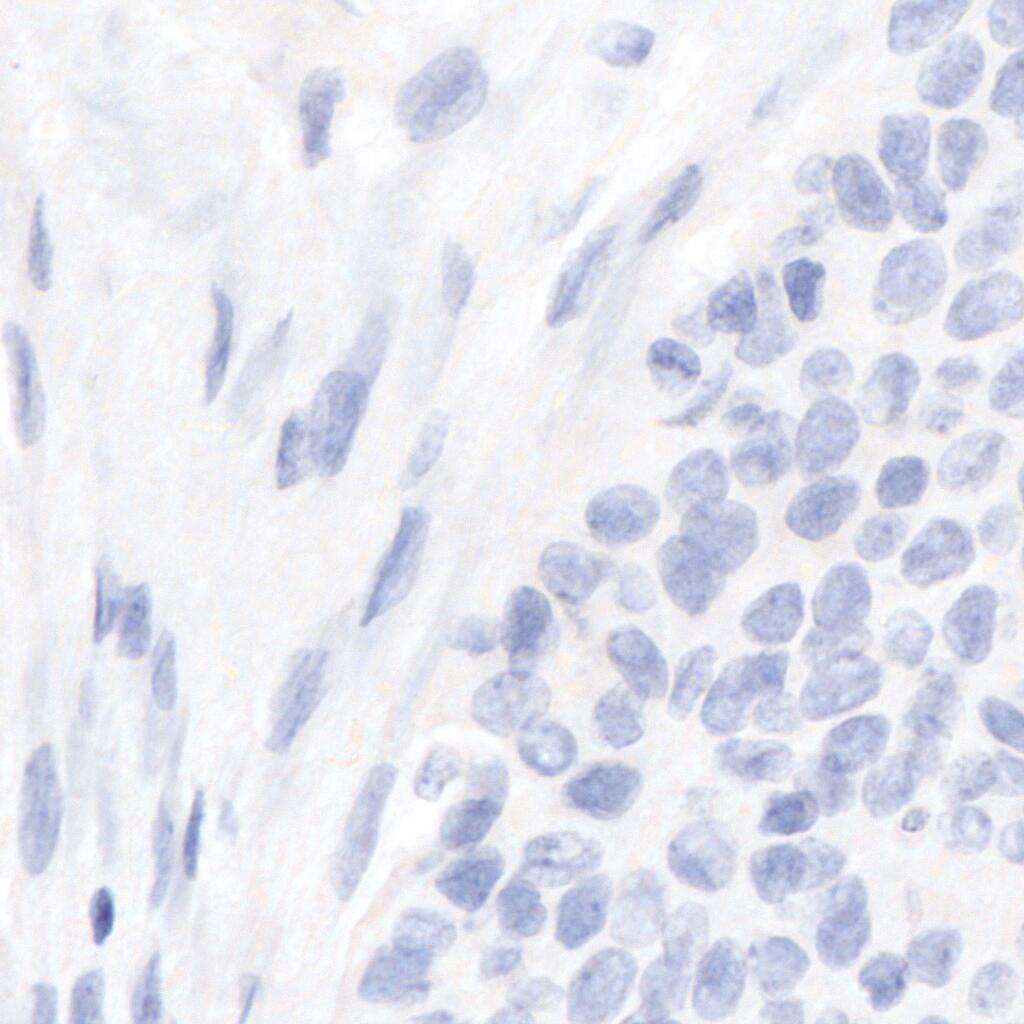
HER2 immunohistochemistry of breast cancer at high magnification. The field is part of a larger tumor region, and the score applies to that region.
Region's HER2 IHC score: 0 (negative).